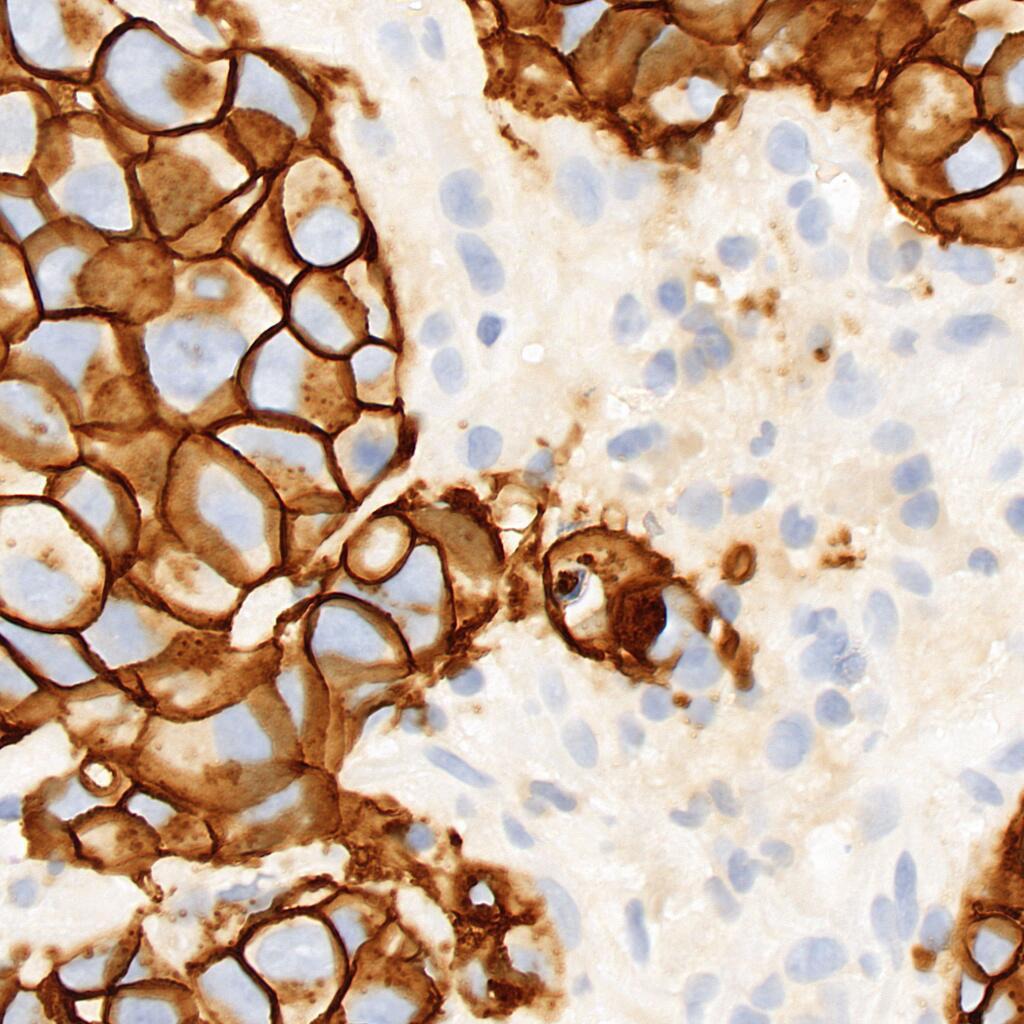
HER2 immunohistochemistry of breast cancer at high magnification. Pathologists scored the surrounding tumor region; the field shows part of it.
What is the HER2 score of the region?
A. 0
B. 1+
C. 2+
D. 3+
D. 3+